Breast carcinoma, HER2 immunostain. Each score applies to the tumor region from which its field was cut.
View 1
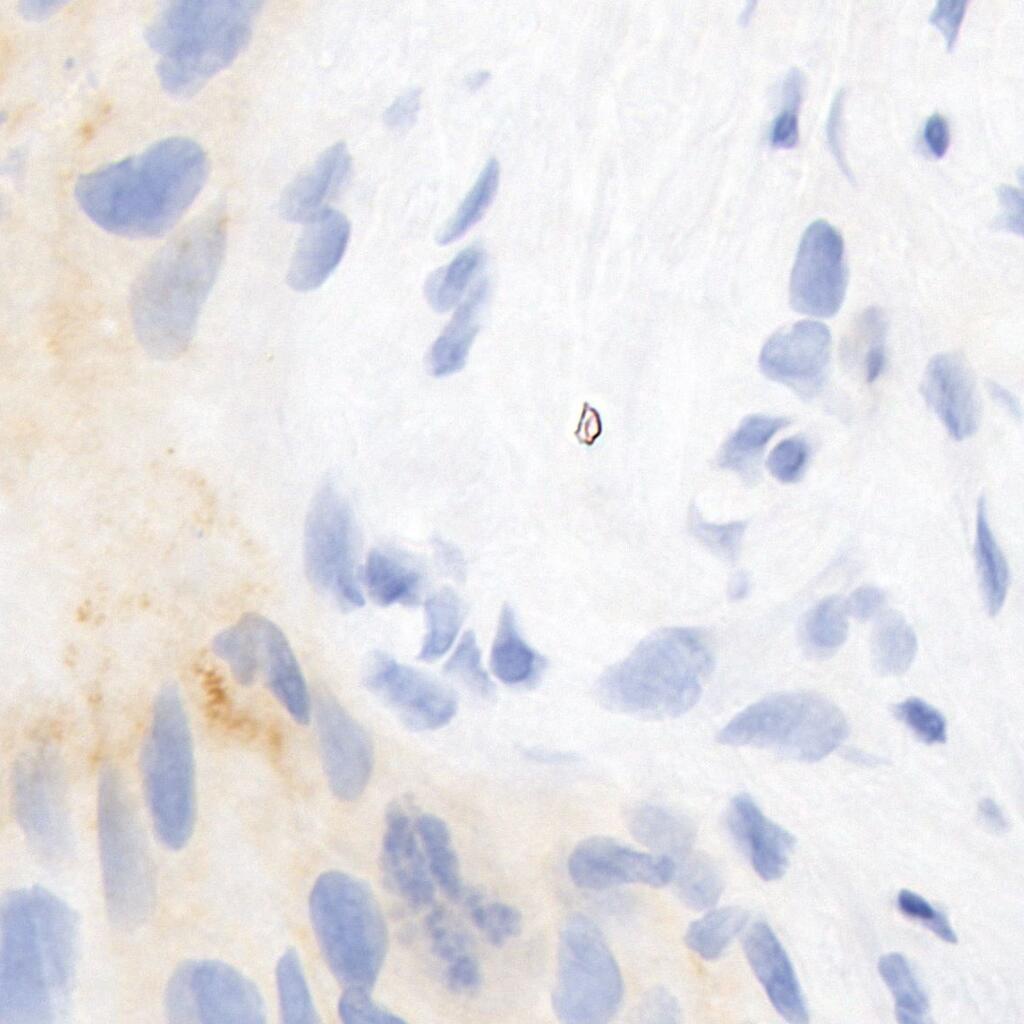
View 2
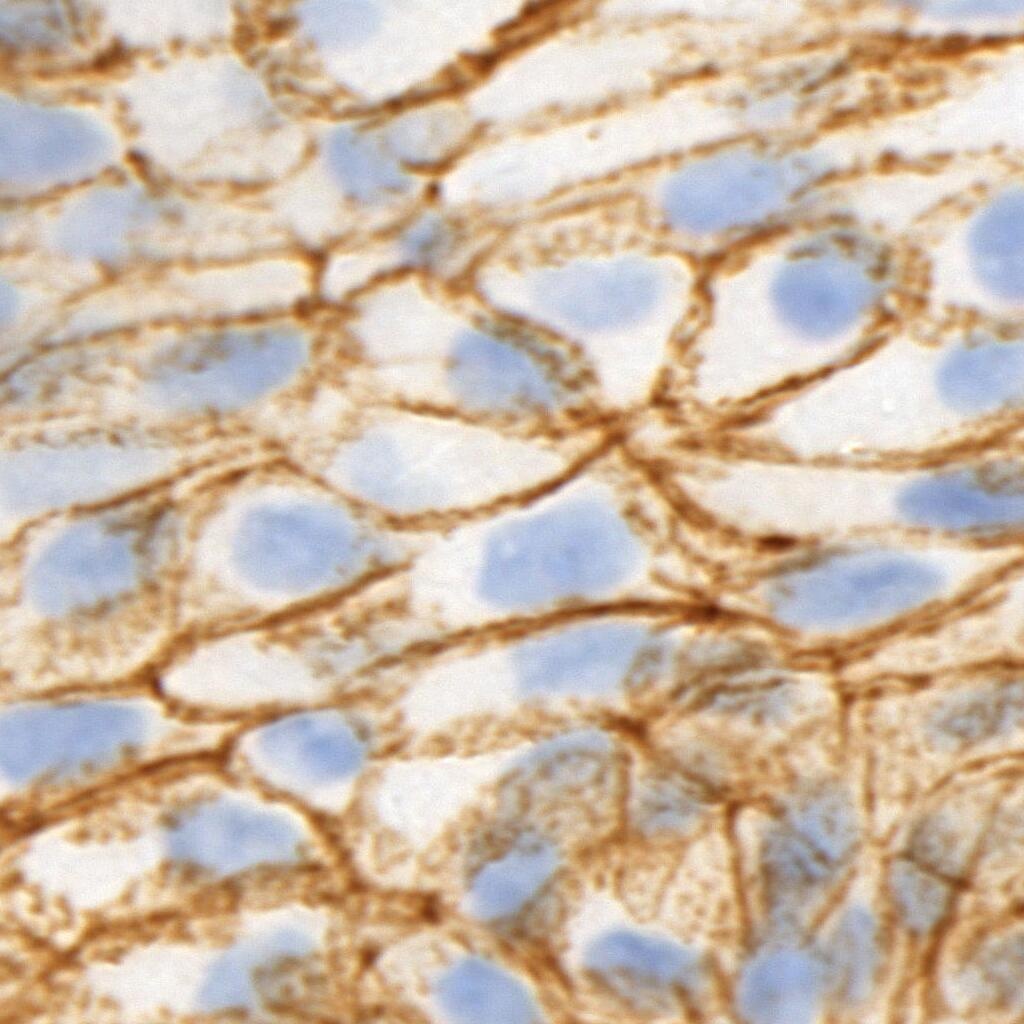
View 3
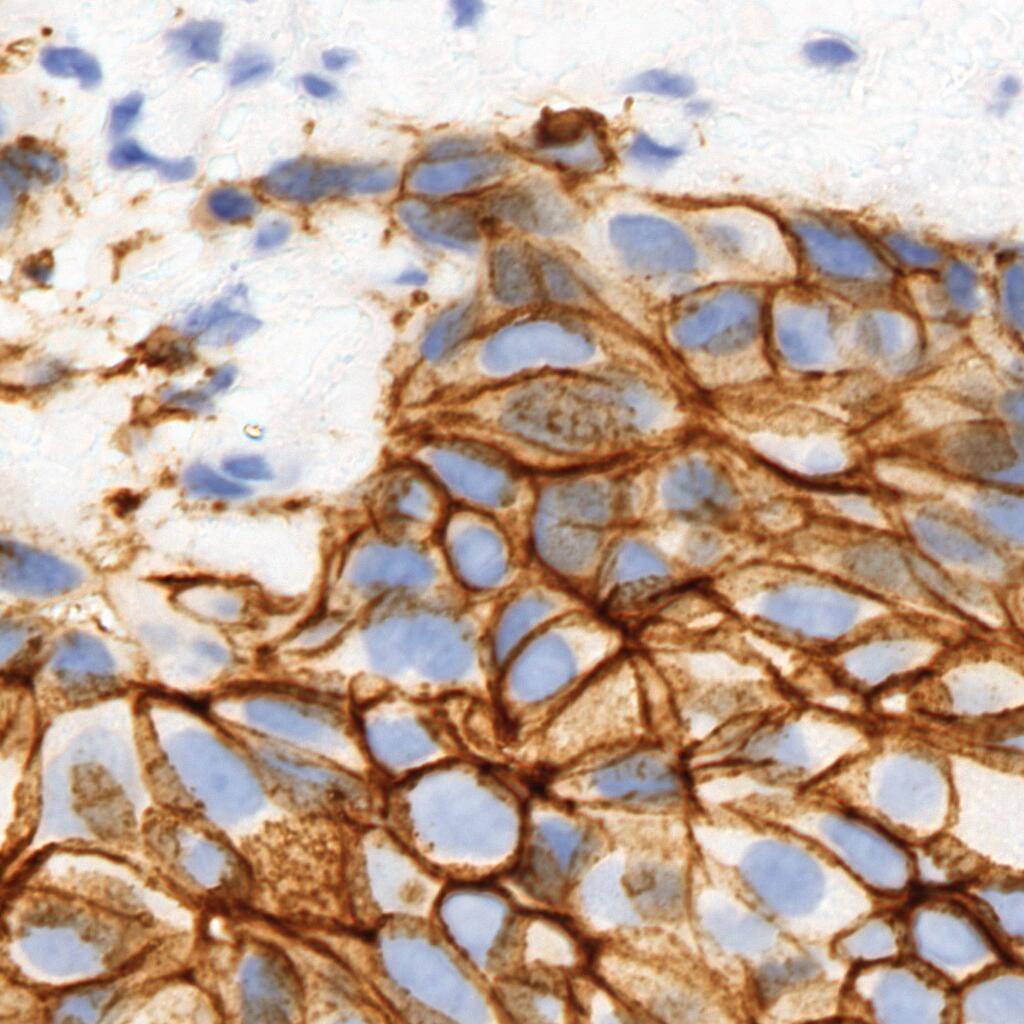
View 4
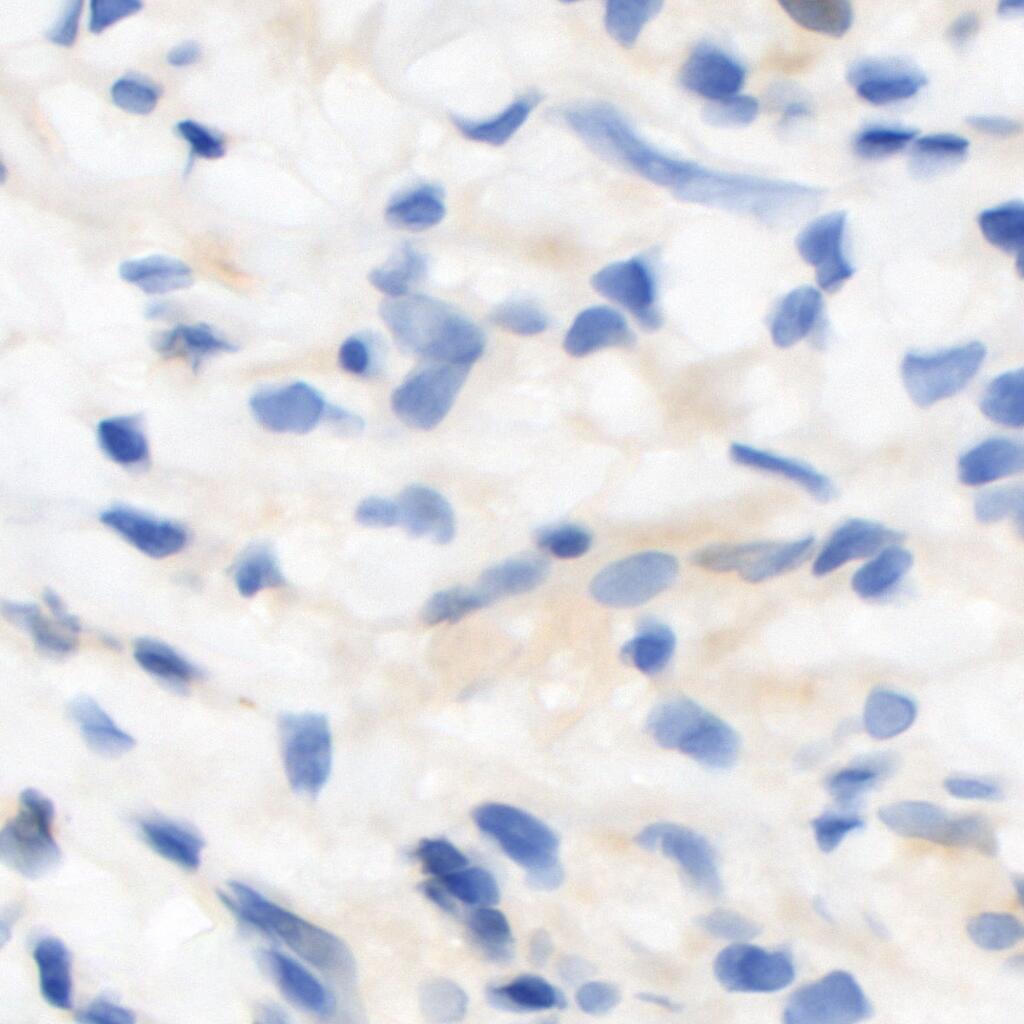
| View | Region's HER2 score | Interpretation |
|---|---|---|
| 1 | 0 | negative |
| 2 | 2+ | equivocal |
| 3 | 3+ | positive |
| 4 | 0 | negative |